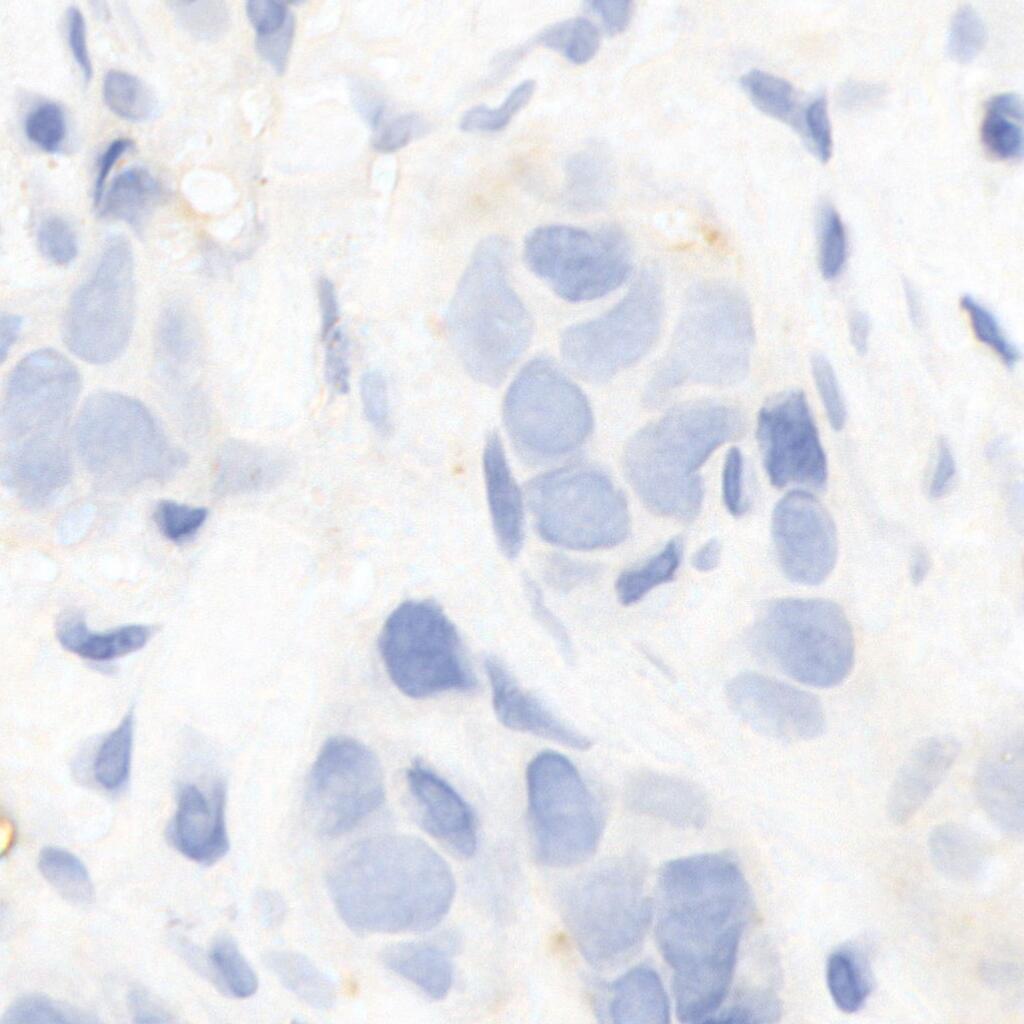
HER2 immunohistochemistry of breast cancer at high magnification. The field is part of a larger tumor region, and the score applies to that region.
The region is negative for HER2 by immunohistochemistry (score 0).